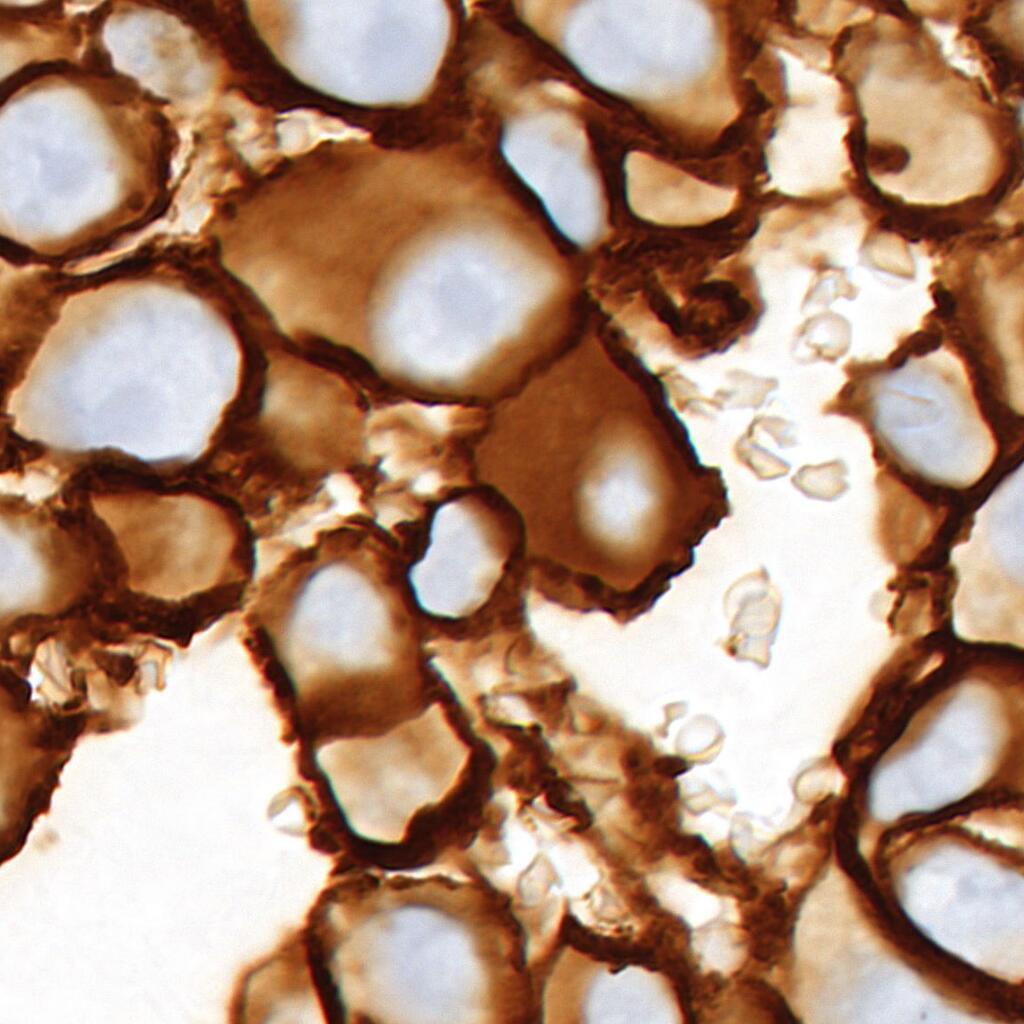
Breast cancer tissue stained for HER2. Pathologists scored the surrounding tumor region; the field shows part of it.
IHC score of the tumor region: 3+, positive. This score means intense, complete circumferential membrane staining in over 10% of tumor cells.